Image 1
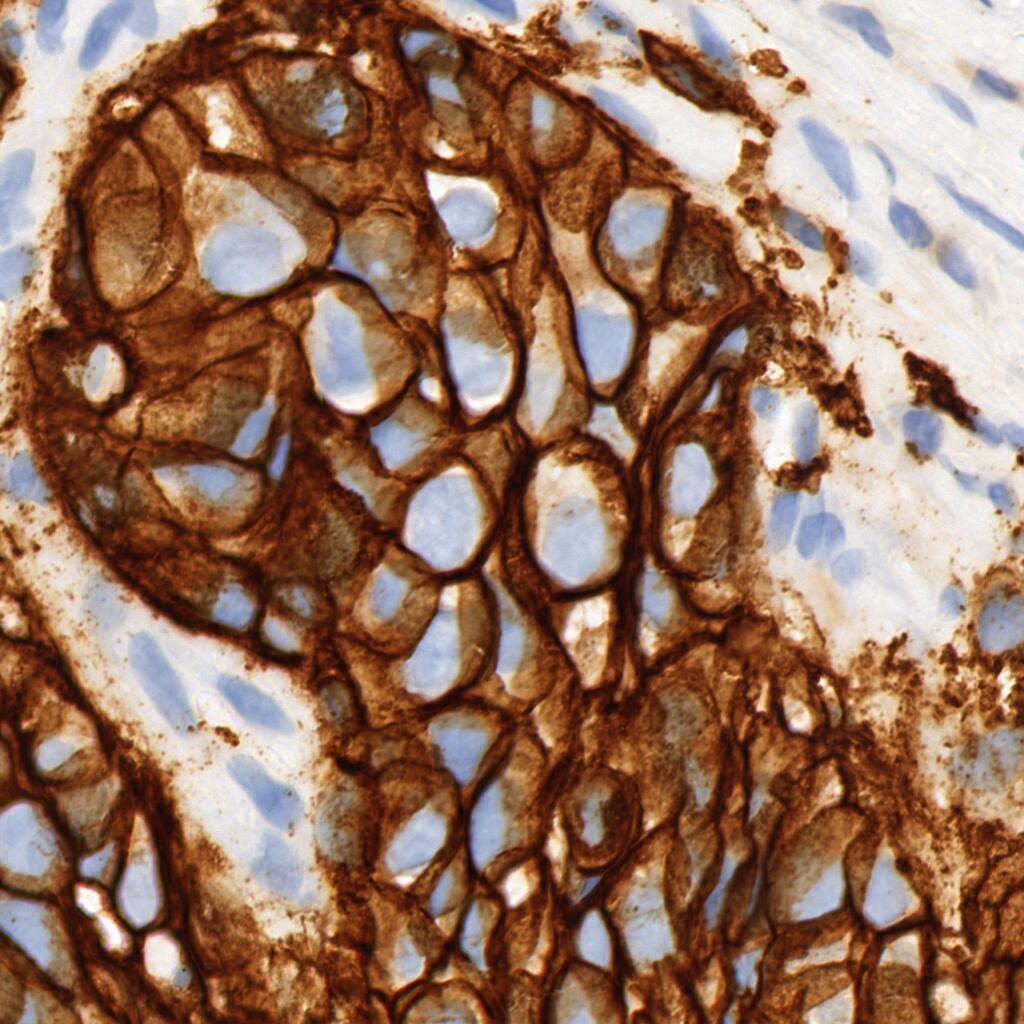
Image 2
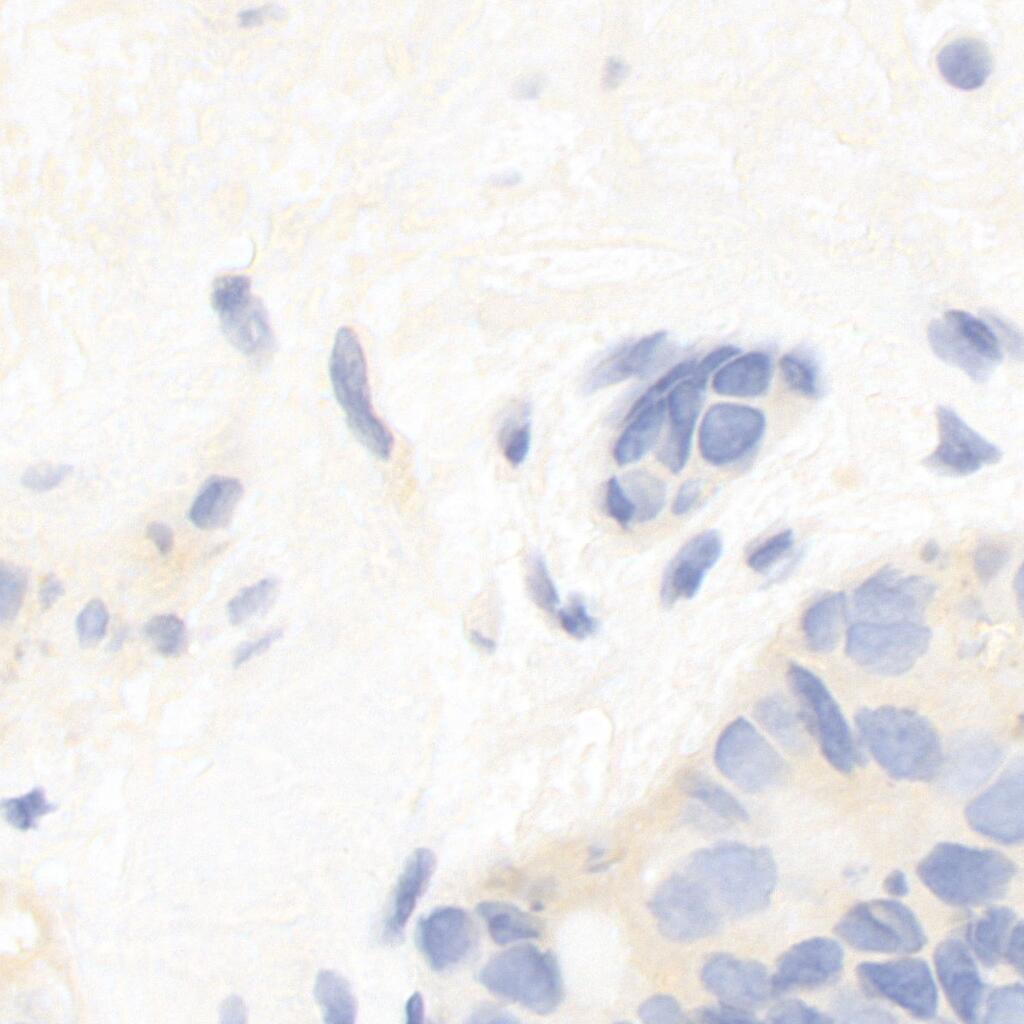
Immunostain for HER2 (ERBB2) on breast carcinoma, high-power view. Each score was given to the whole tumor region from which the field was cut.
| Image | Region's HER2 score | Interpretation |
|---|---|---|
| 1 | 3+ | positive |
| 2 | 0 | negative |